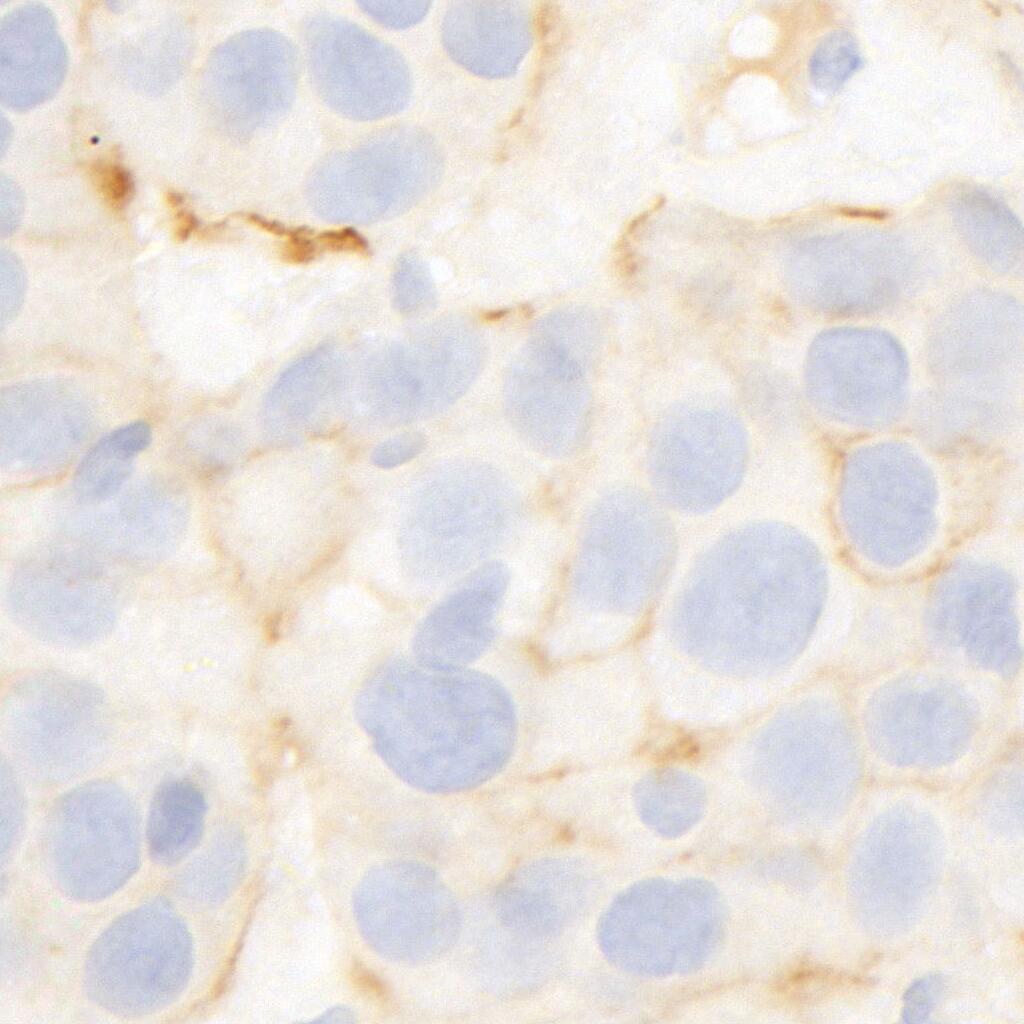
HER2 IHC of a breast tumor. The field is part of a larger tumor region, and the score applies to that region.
The region scores 1+, a score defined as faint or weak, incomplete membrane staining. The result is negative.